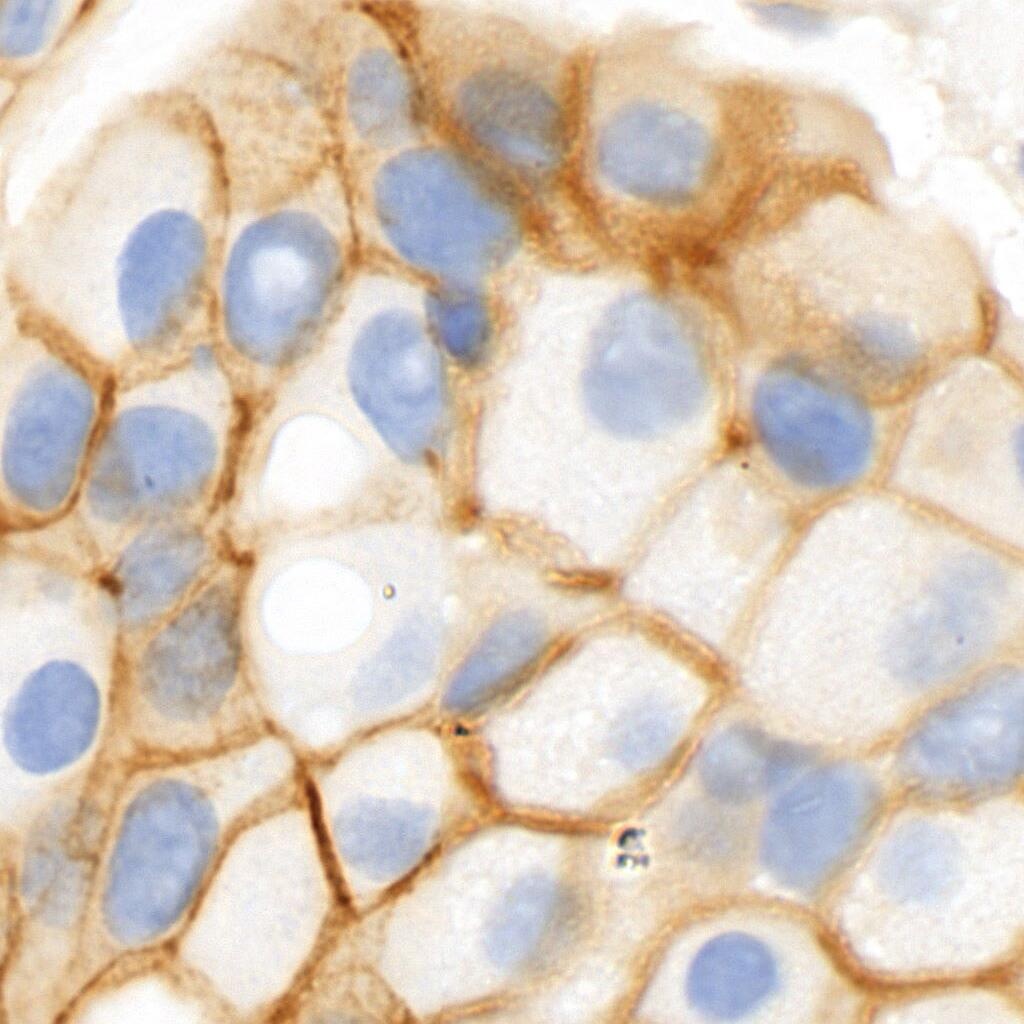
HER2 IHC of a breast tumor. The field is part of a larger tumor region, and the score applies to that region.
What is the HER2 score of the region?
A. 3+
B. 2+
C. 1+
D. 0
B. 2+